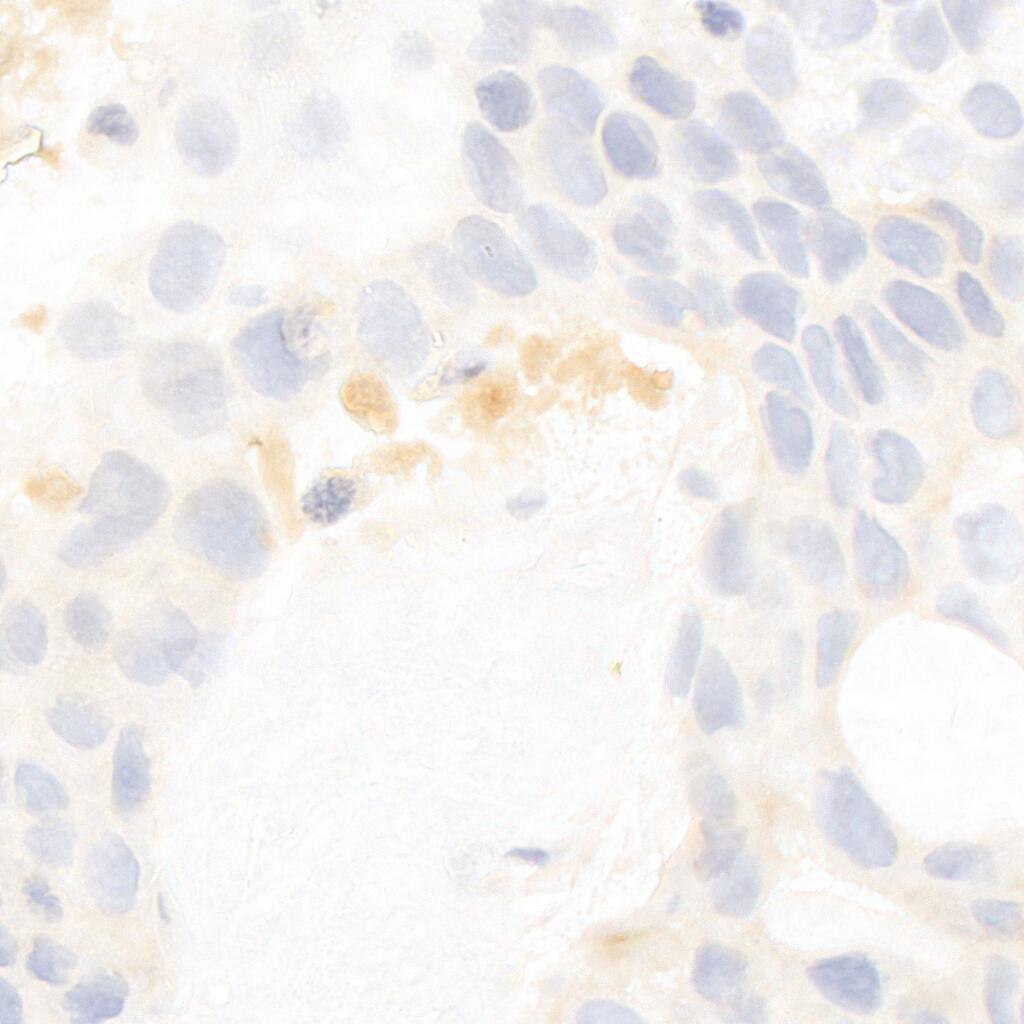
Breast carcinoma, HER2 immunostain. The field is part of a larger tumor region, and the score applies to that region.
The region is negative for HER2 by immunohistochemistry (score 0). One field does not decide a patient's score, which is read over all tumor cells in the specimen.